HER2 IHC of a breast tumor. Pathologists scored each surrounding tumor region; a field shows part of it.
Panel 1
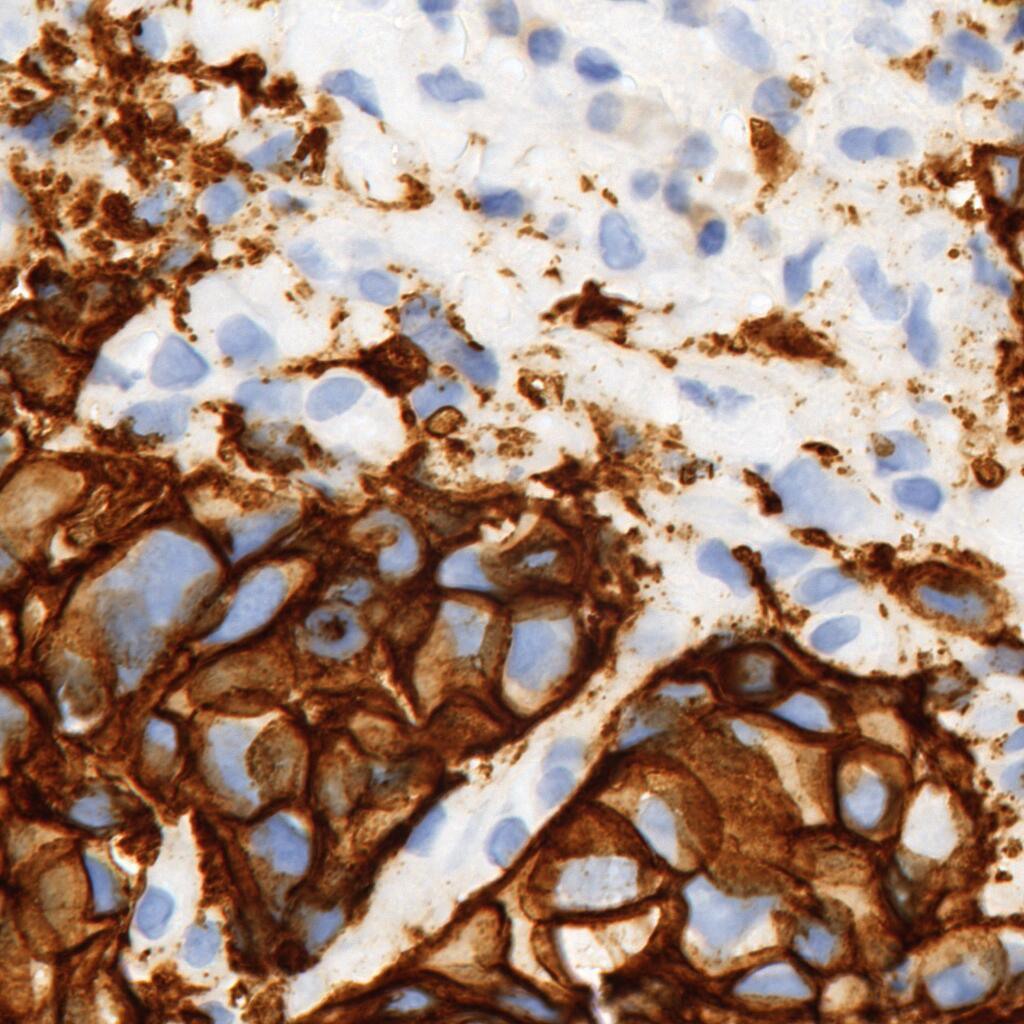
The region scores 3+, which is positive.
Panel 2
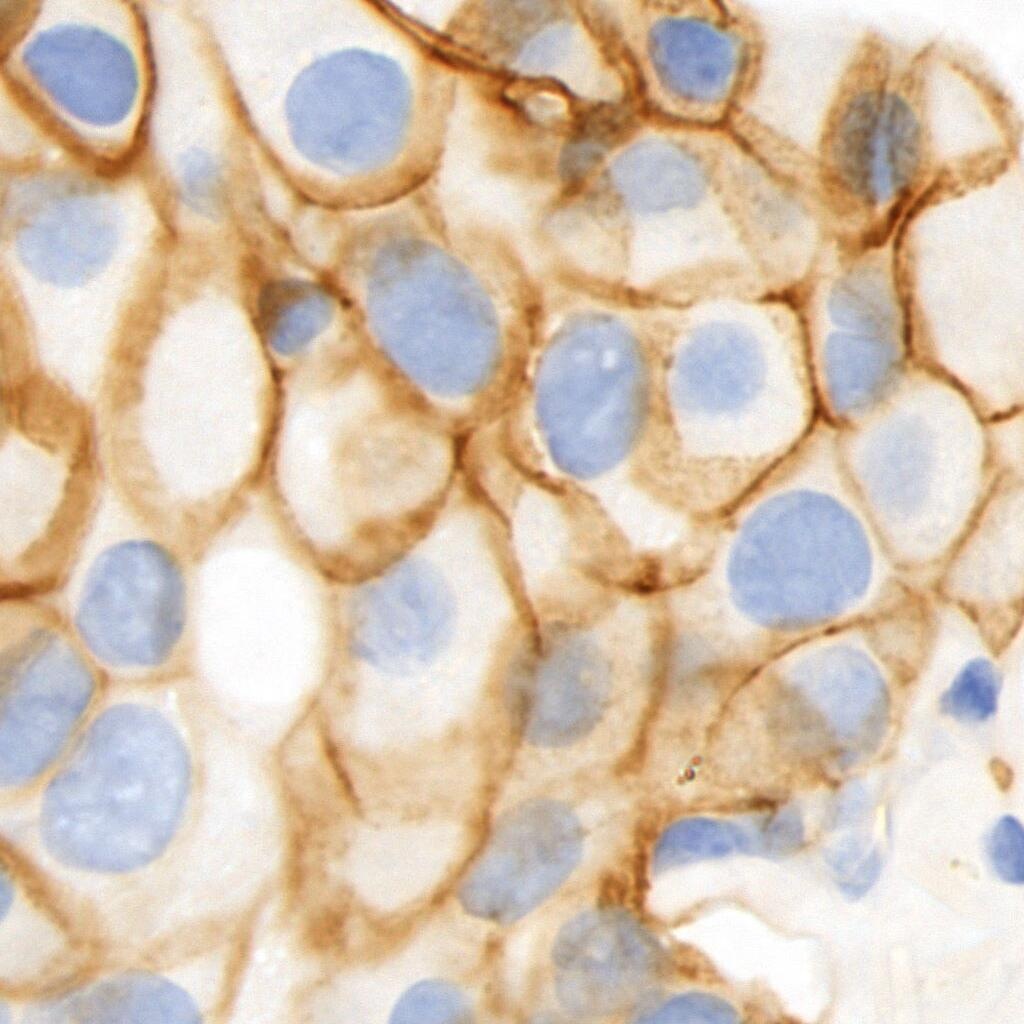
IHC score of the tumor region: 2+ (equivocal).